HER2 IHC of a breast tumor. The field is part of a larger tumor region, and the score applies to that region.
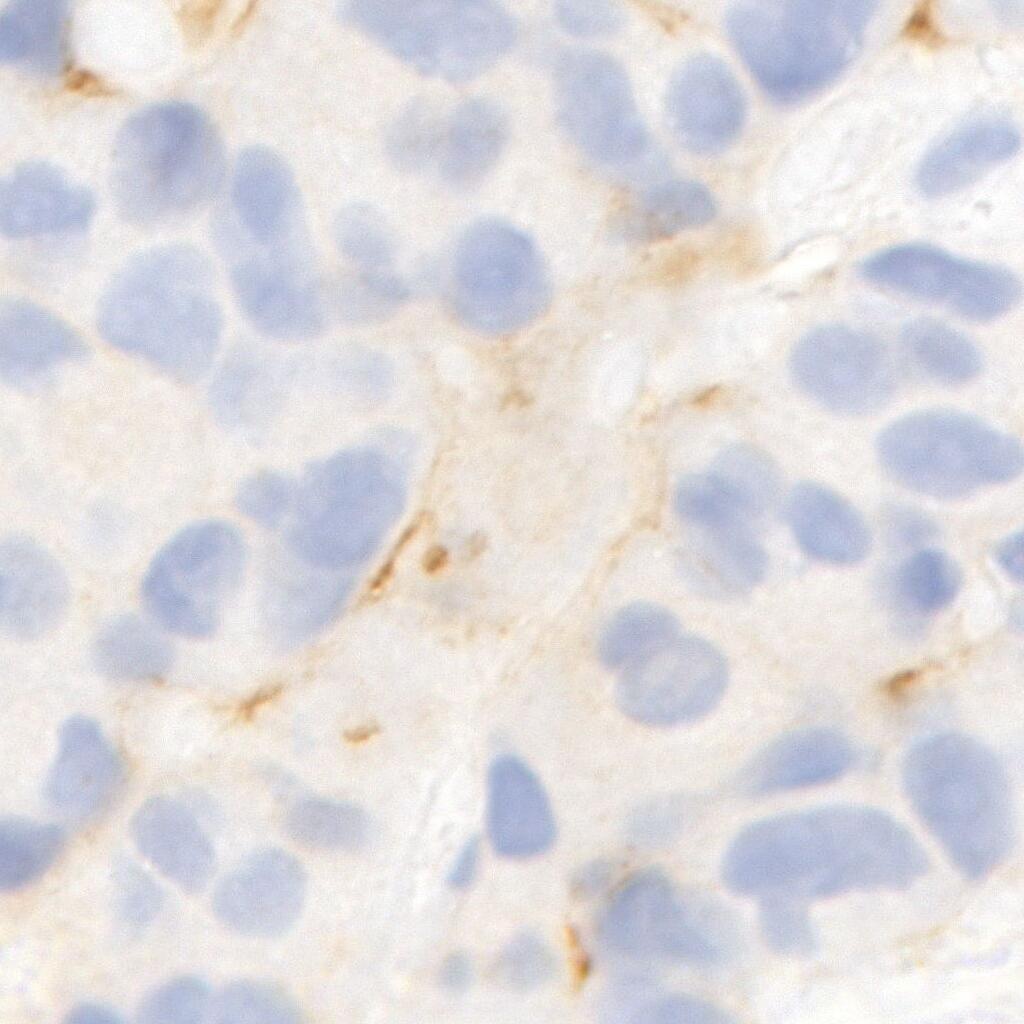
Region's HER2 IHC score: 1+
Interpretation: negative